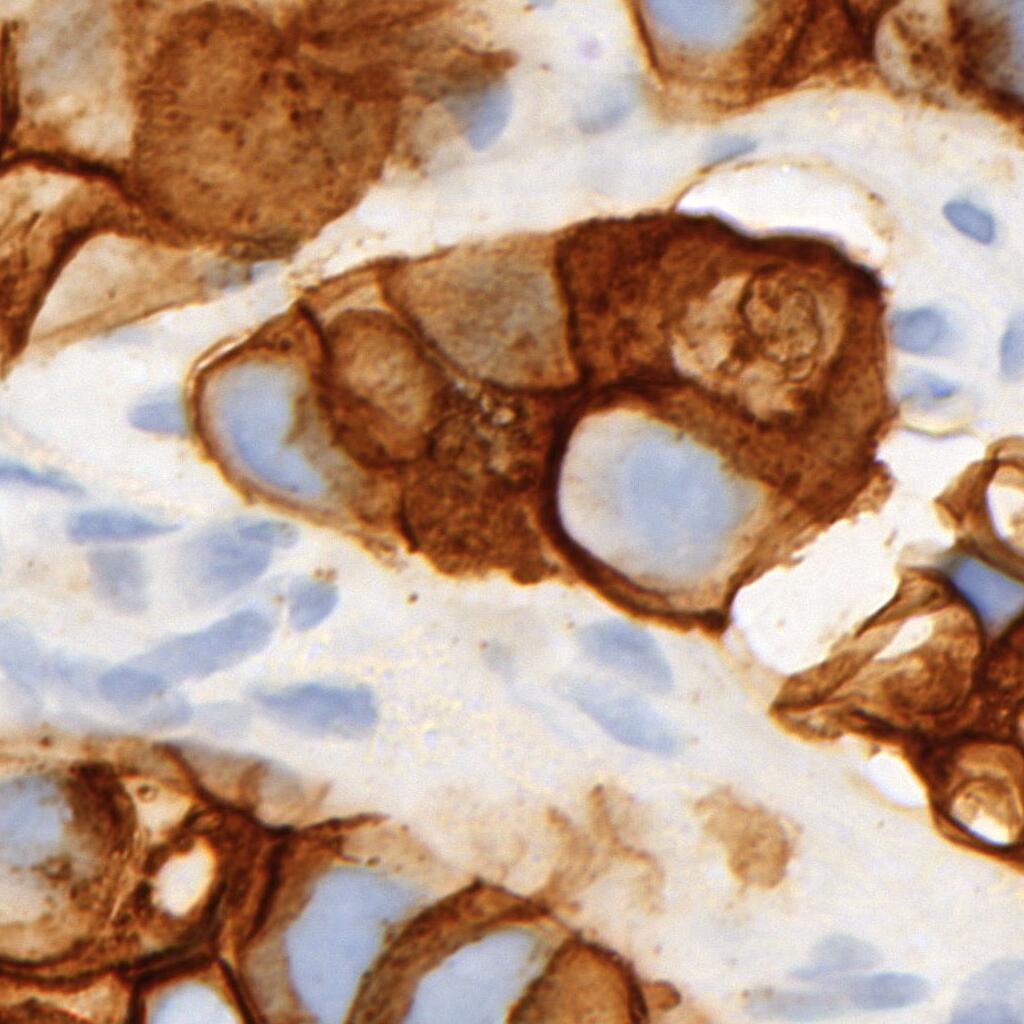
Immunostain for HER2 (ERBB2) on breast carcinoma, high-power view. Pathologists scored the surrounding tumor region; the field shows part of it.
IHC score of the tumor region: 3+
Interpretation: positive